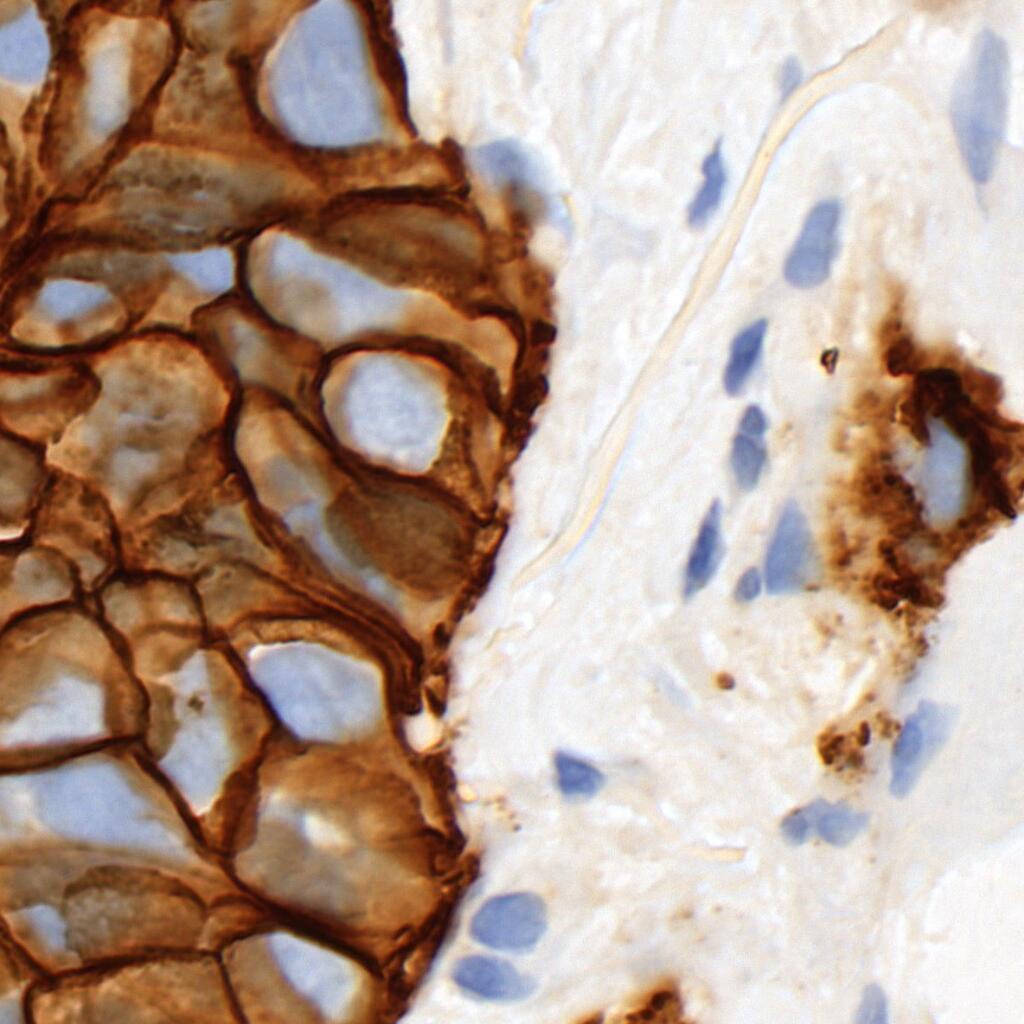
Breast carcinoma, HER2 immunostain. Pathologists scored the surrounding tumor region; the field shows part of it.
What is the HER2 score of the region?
The region is positive for HER2 by immunohistochemistry (score 3+).